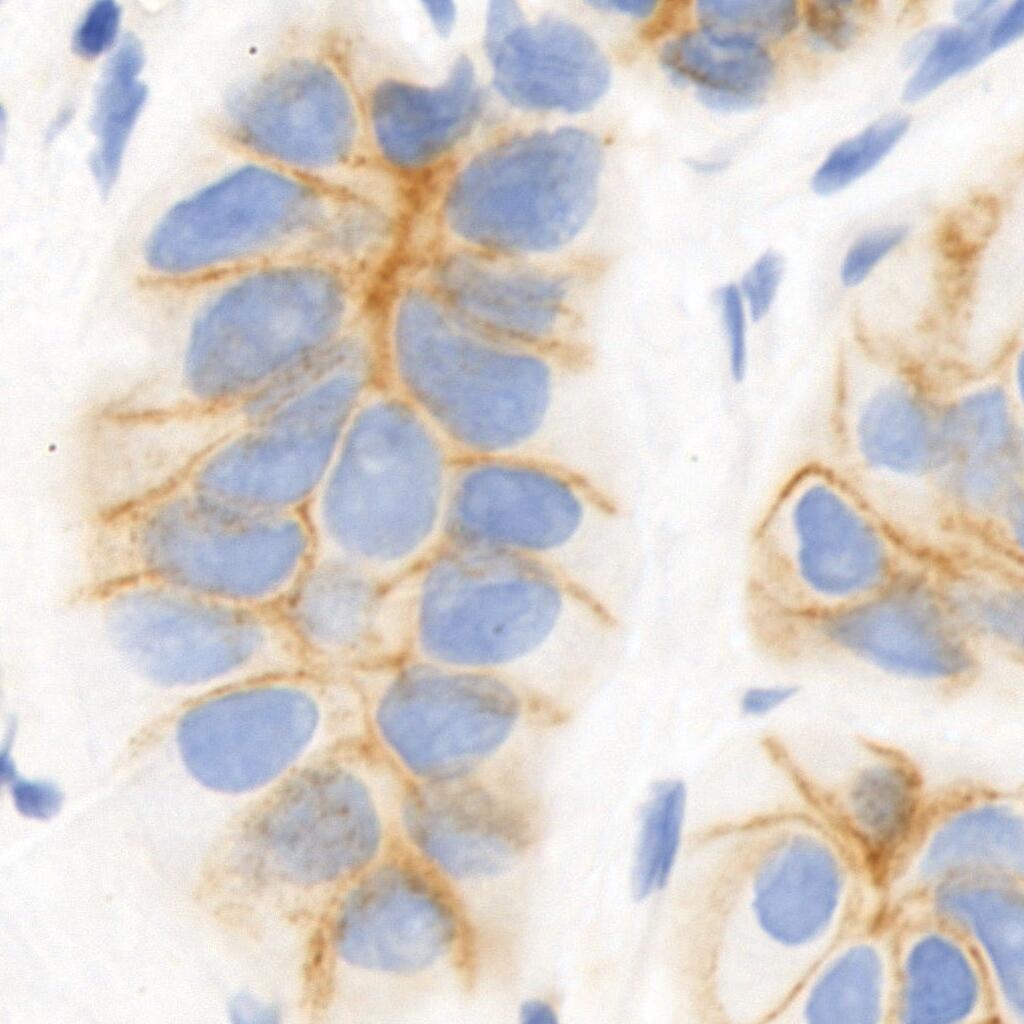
Breast carcinoma, HER2 immunostain.
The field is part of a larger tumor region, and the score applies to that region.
The region scores 2+, which is equivocal.